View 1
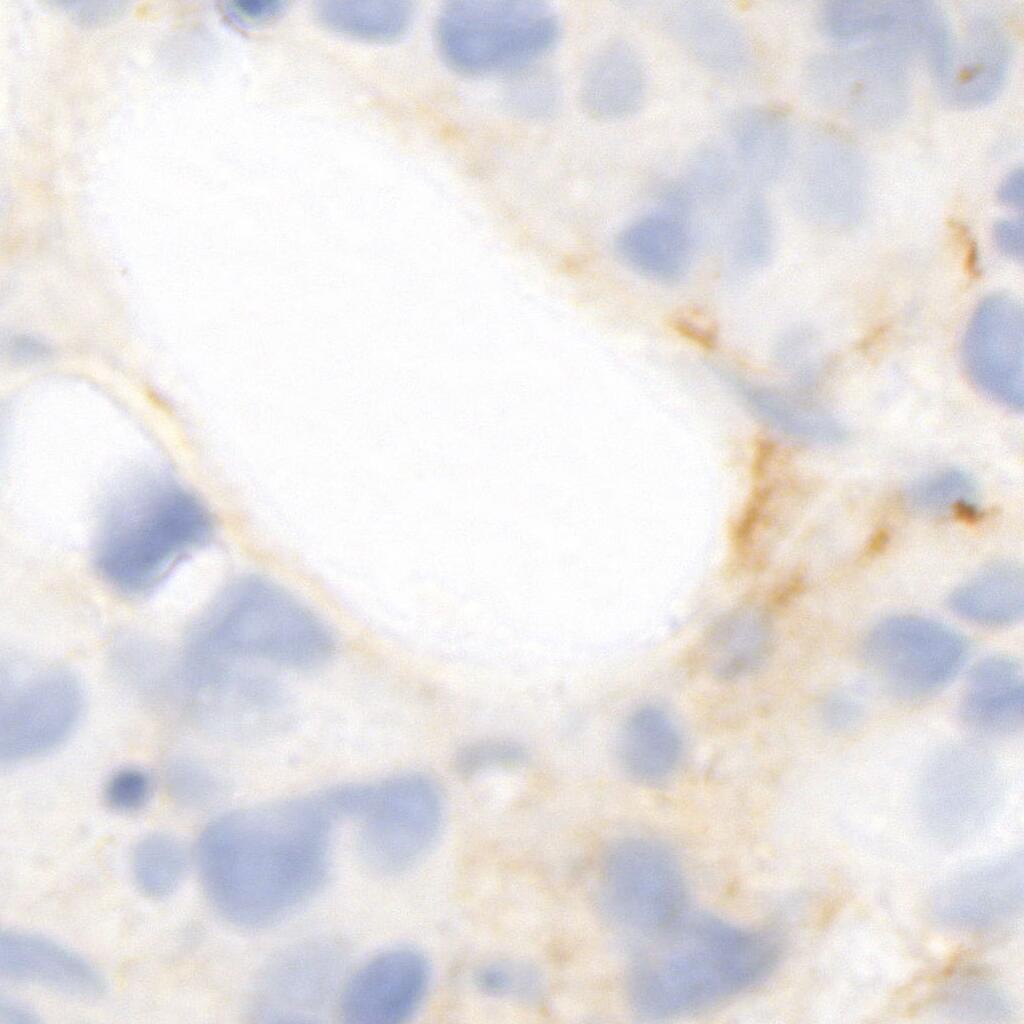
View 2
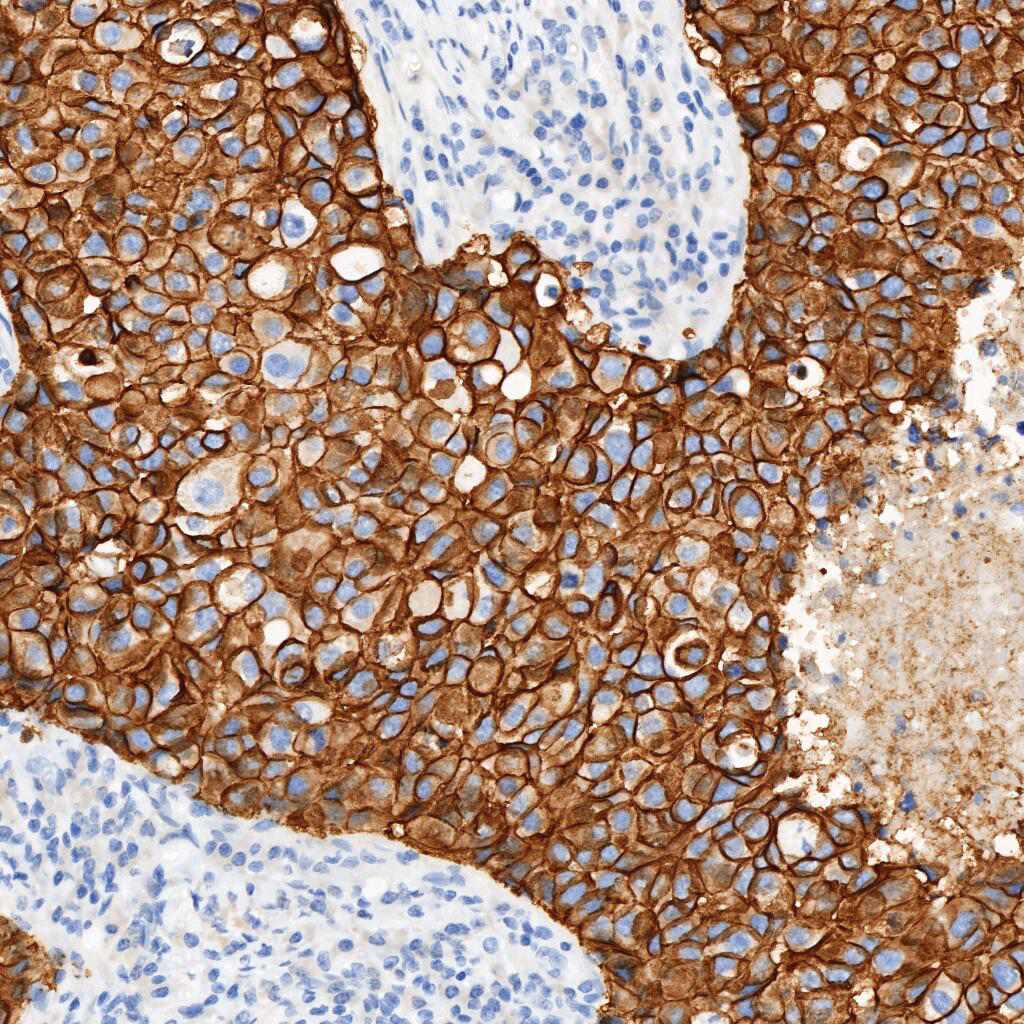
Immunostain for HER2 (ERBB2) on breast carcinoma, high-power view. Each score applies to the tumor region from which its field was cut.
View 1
IHC score of the tumor region: 1+, negative.
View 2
The region scores 3+, which is positive.